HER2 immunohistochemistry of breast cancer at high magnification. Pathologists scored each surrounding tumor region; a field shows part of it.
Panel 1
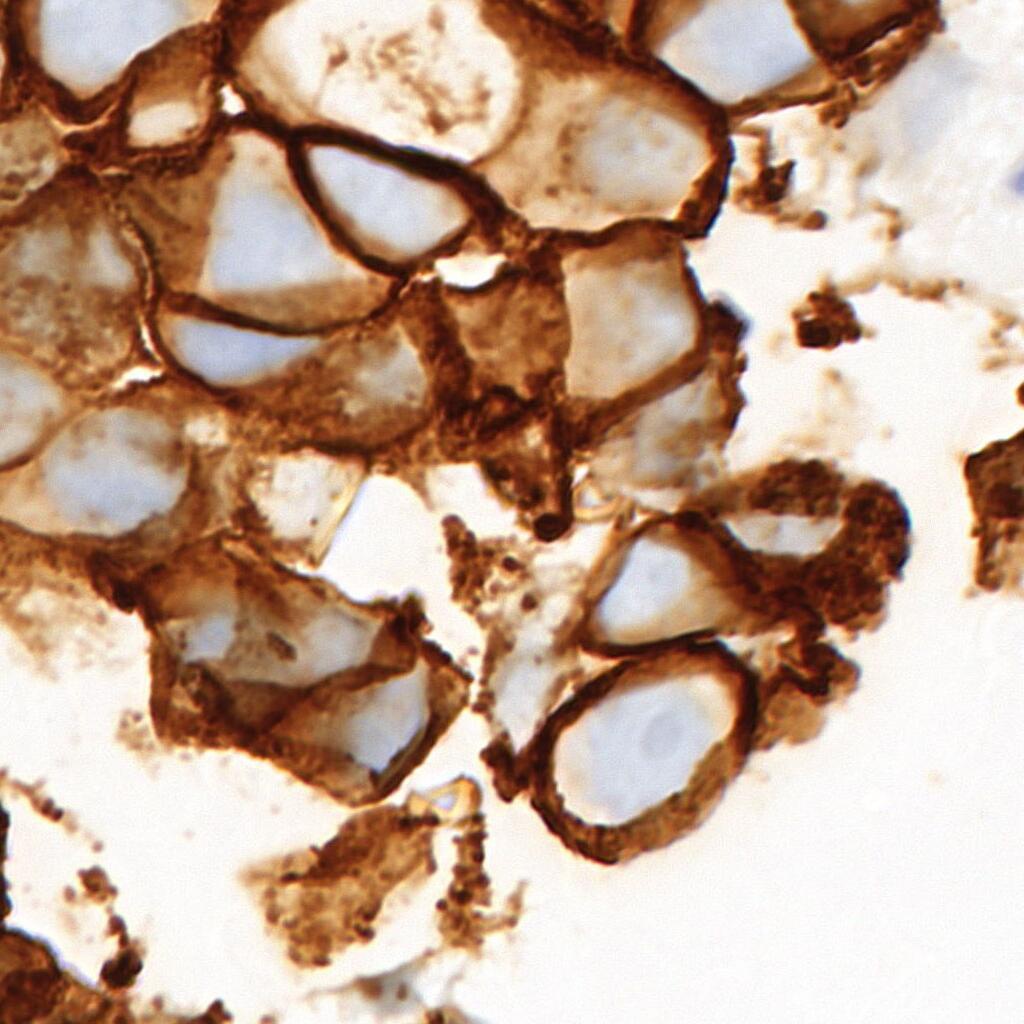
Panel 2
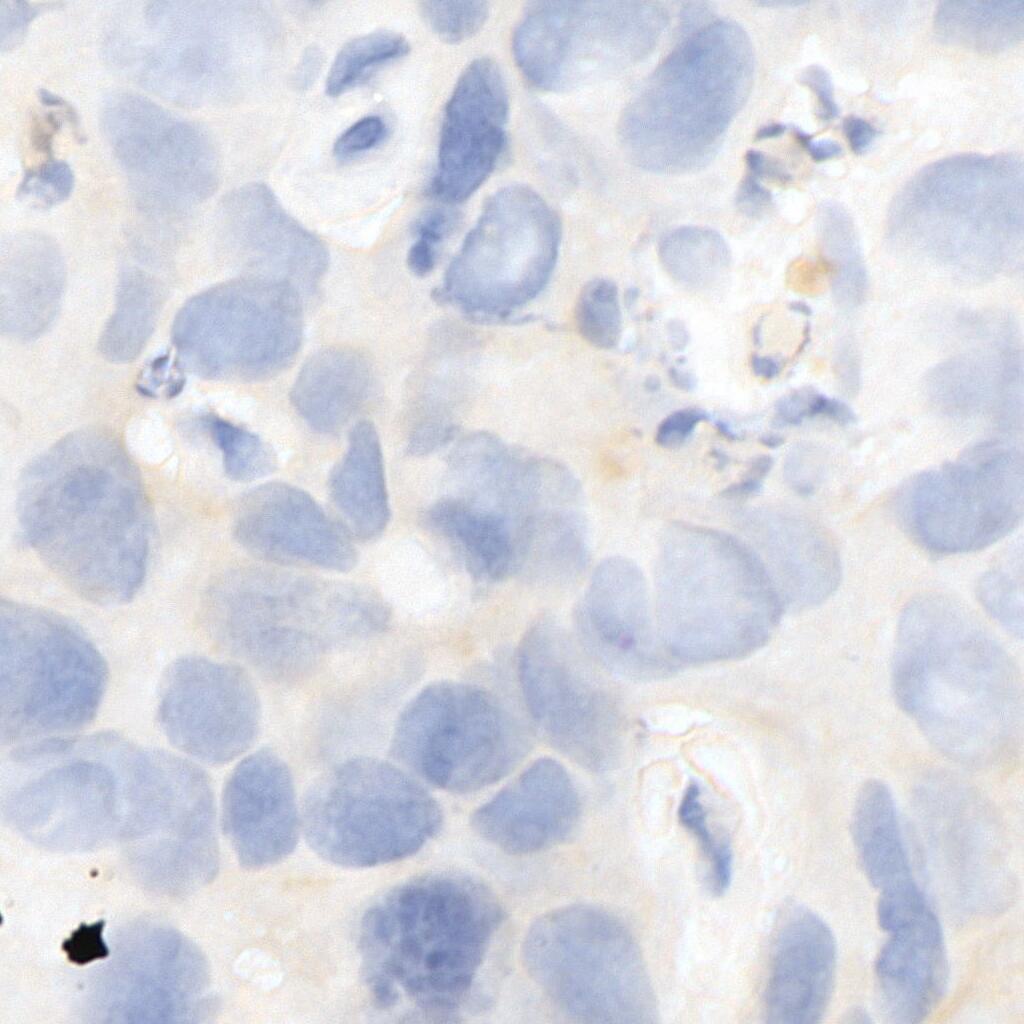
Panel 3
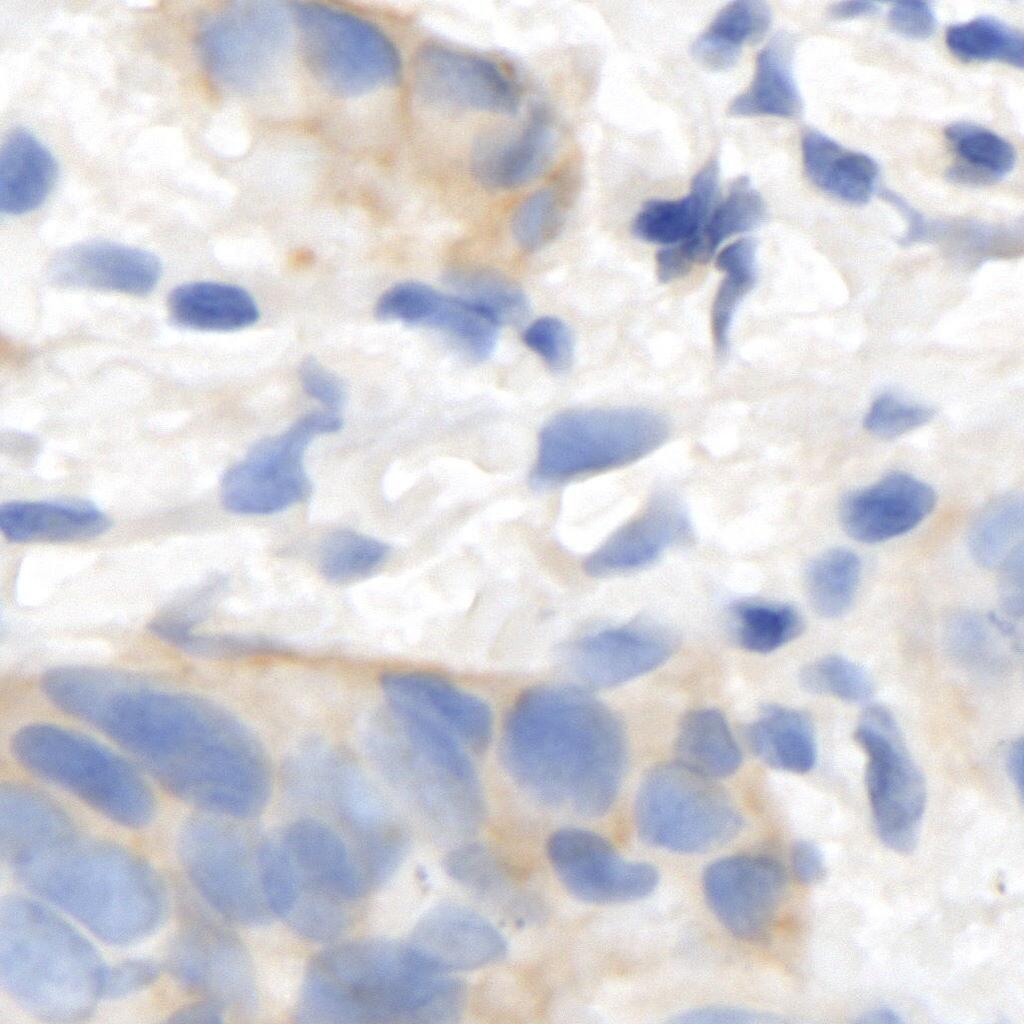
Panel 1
{"region_her2_score": "3+", "interpretation": "positive"}
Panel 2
{"region_her2_ihc_score": "0", "interpretation": "negative"}
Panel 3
{"region_her2_score": "1+", "interpretation": "negative"}